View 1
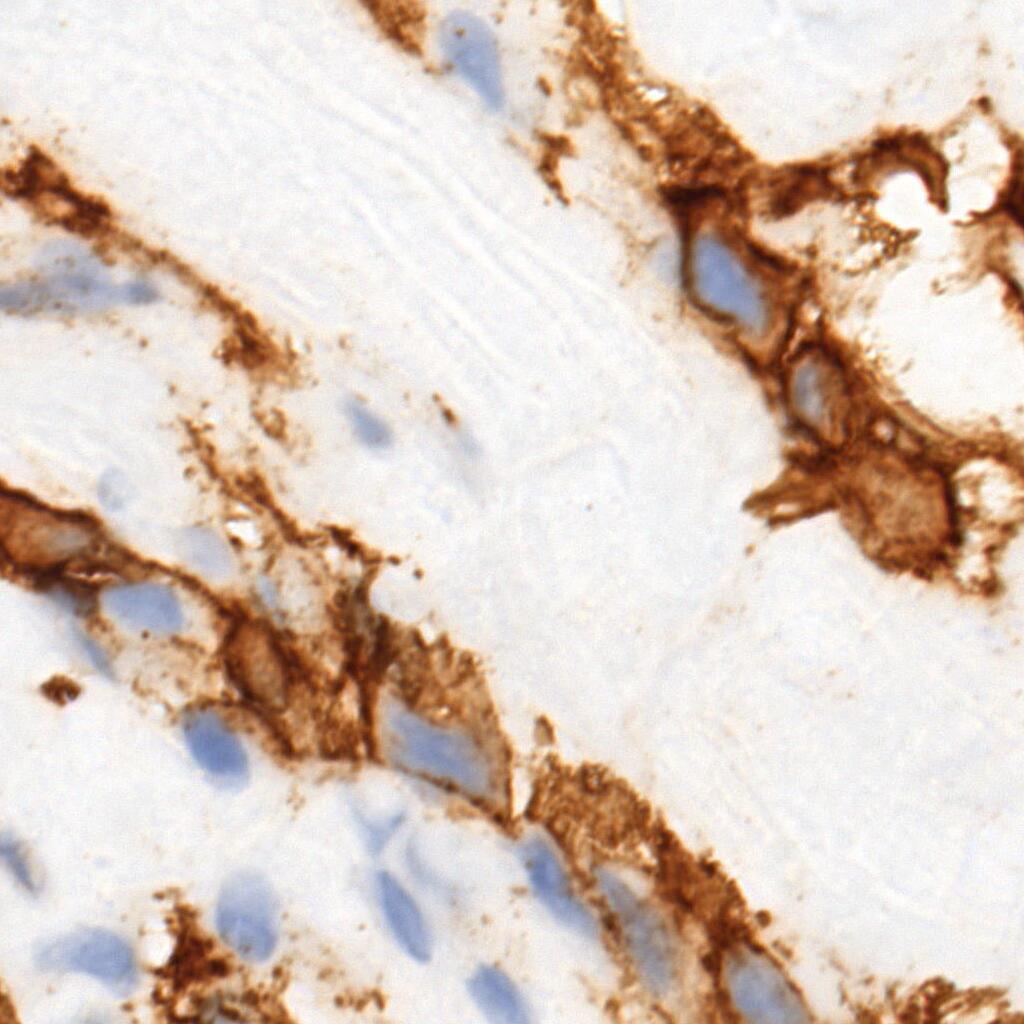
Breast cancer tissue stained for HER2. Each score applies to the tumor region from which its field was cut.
Region's HER2 IHC score: 3+ (positive).
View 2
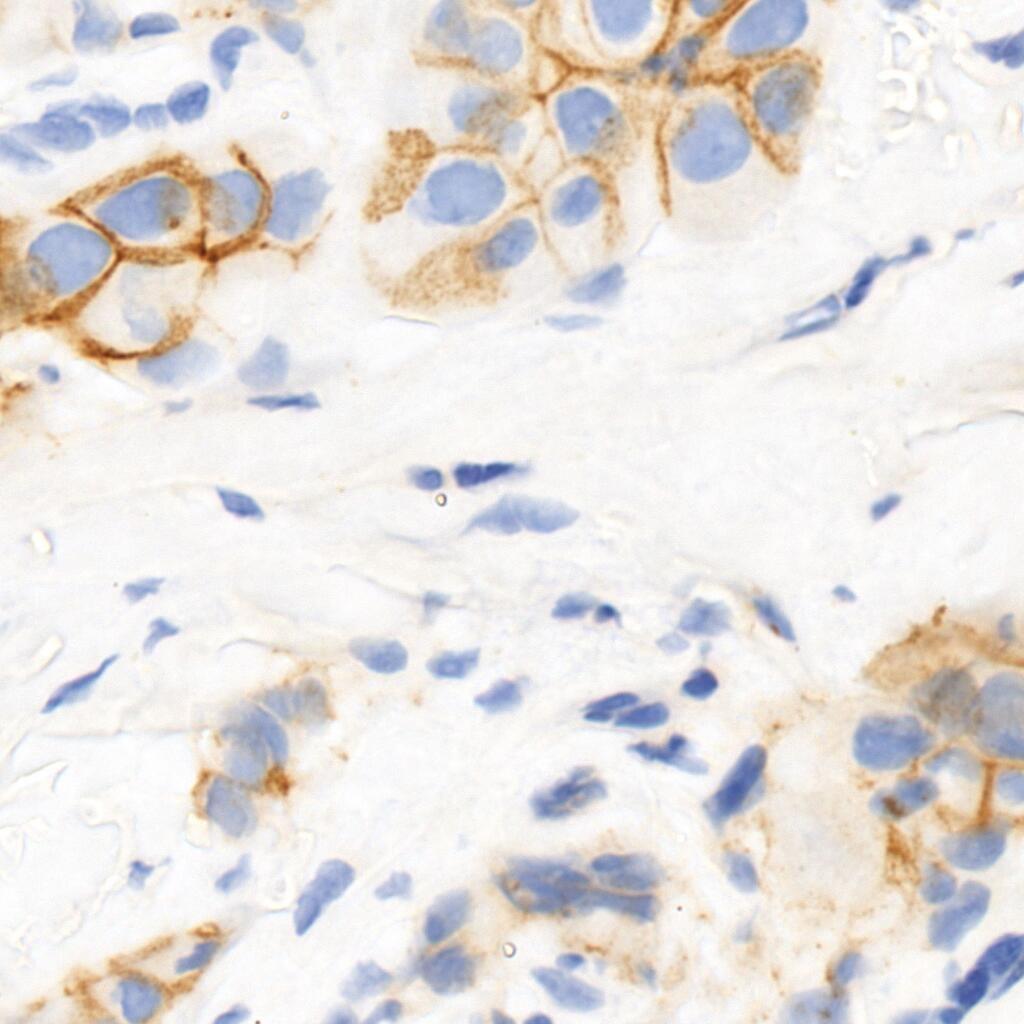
HER2 score of the region: 2+, equivocal. This score means weak to moderate complete membrane staining in more than 10% of tumor cells.
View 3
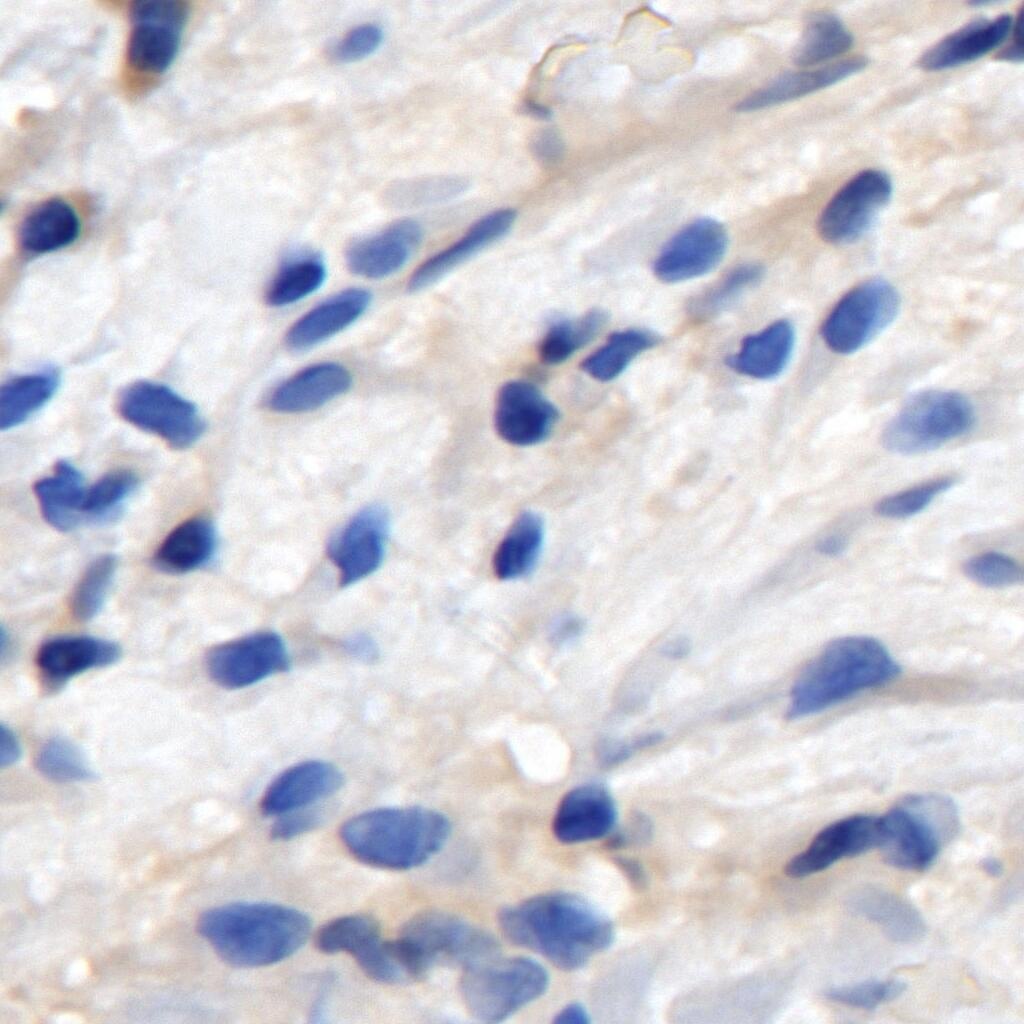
The region scores 0, which is negative.